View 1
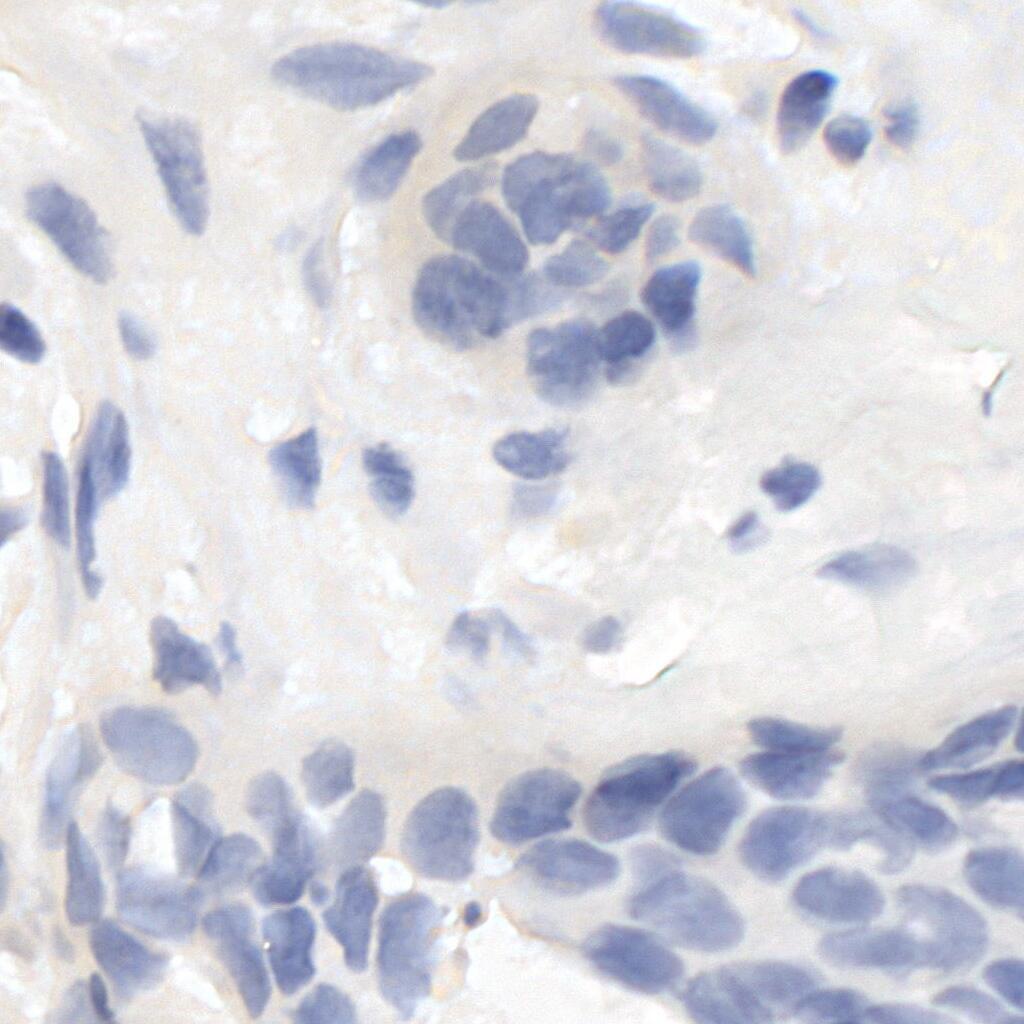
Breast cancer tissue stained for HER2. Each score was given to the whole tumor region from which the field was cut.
HER2 score of the region: 0
Interpretation: negative
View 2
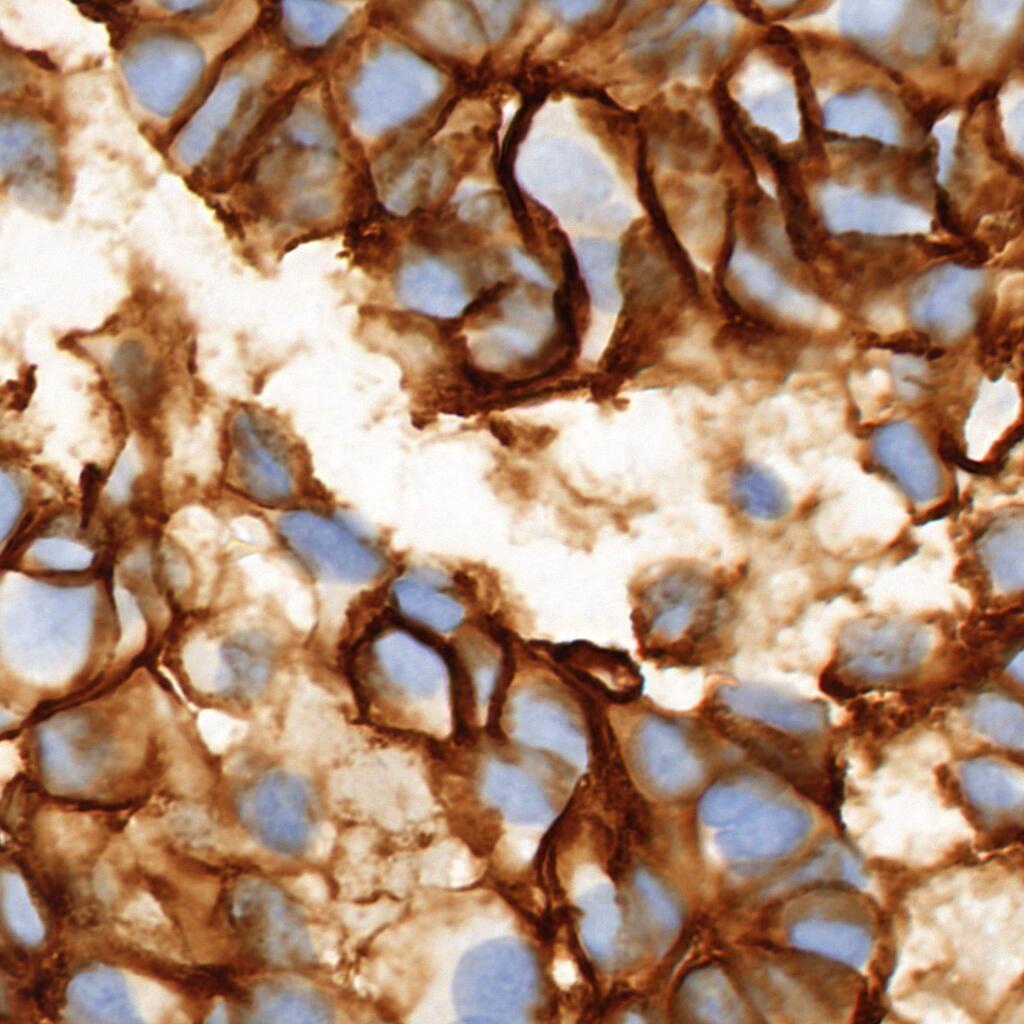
IHC score of the tumor region: 3+
Interpretation: positive
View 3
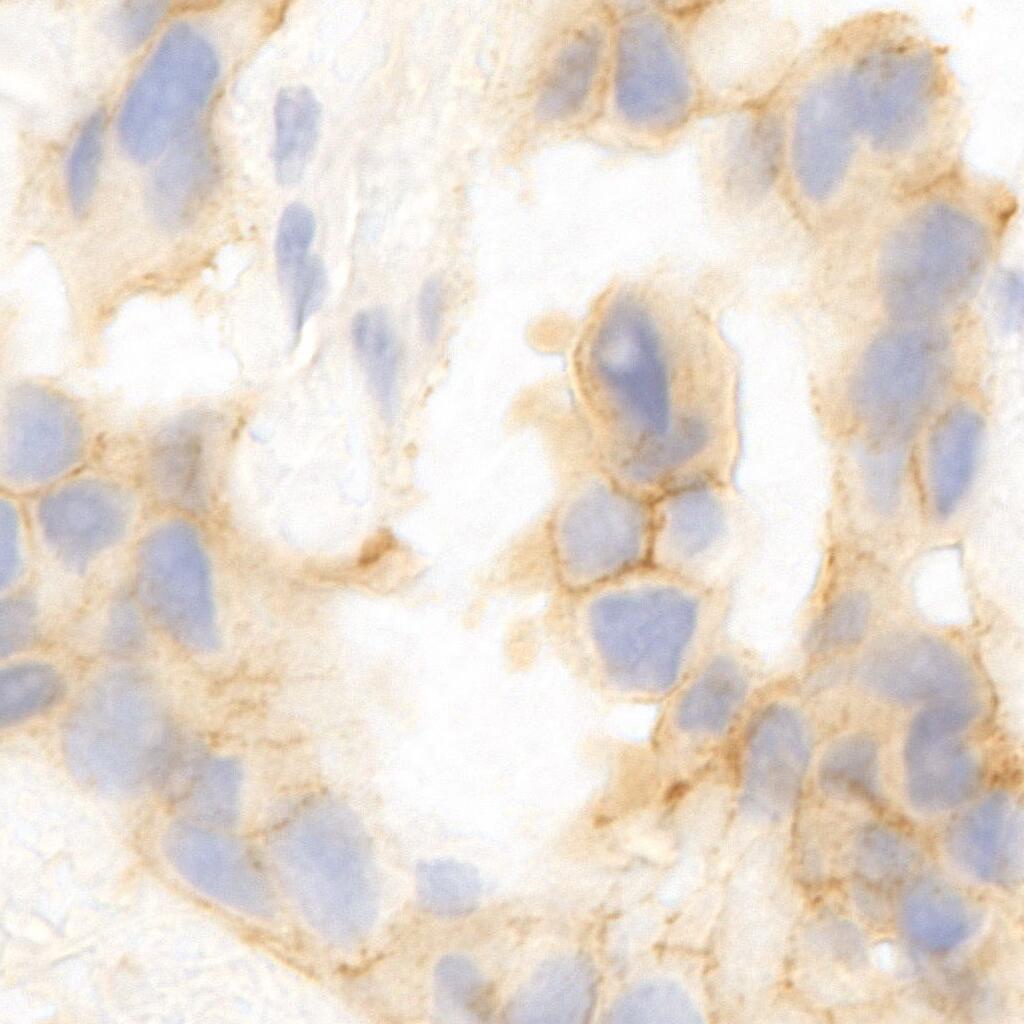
Region's HER2 IHC score: 1+
Interpretation: negative